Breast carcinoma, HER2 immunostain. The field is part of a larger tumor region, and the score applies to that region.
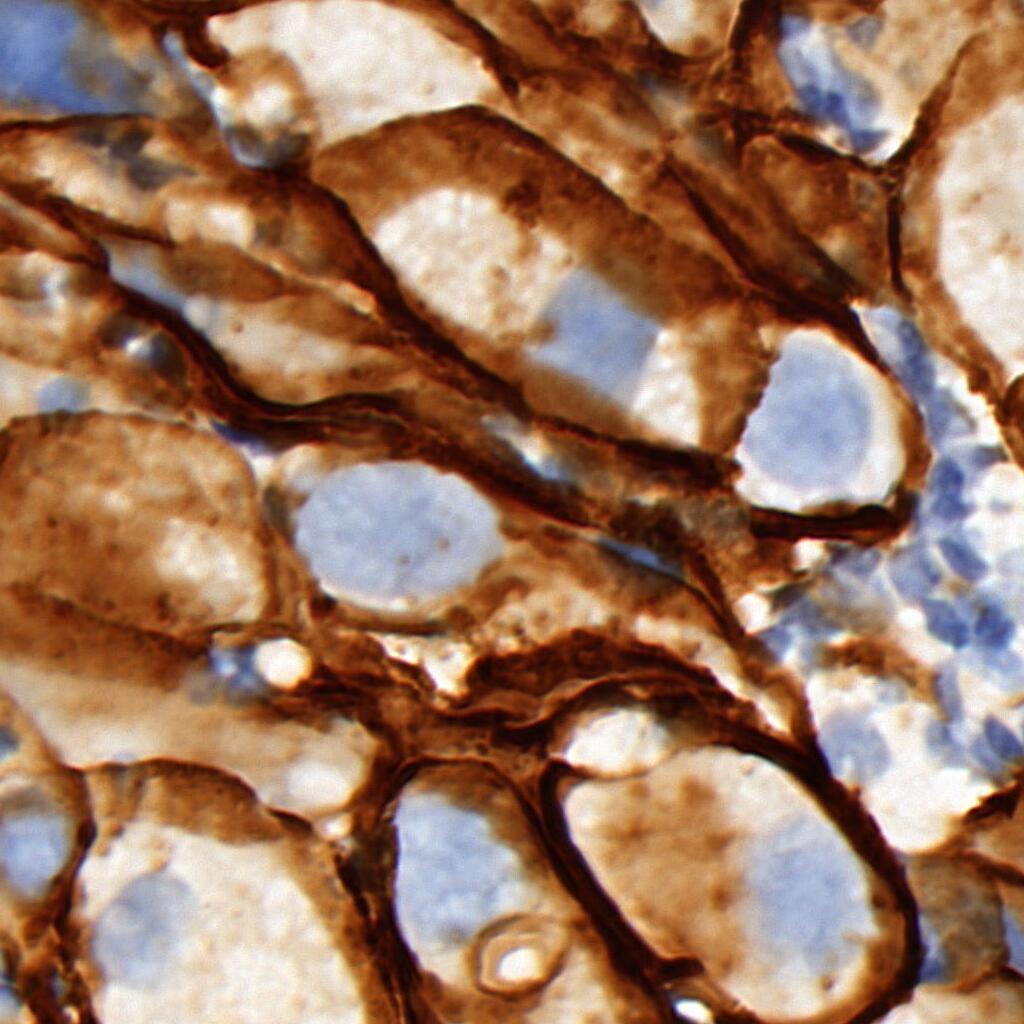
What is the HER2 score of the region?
HER2 score of the region: 3+, positive.